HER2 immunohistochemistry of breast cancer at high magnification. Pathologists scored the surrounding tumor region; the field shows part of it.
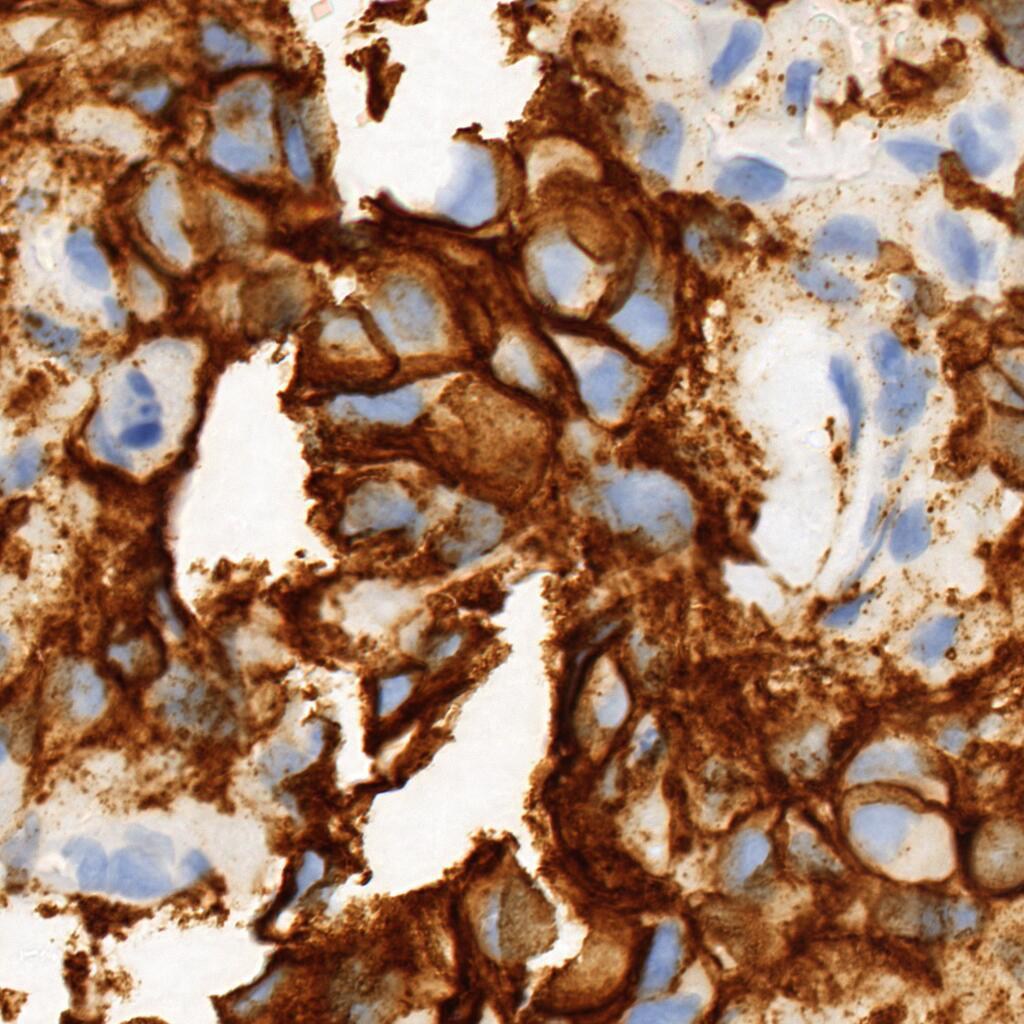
The region scores 3+, a score defined as strong, complete circumferential membrane staining in more than 10% of tumor cells. The result is positive.